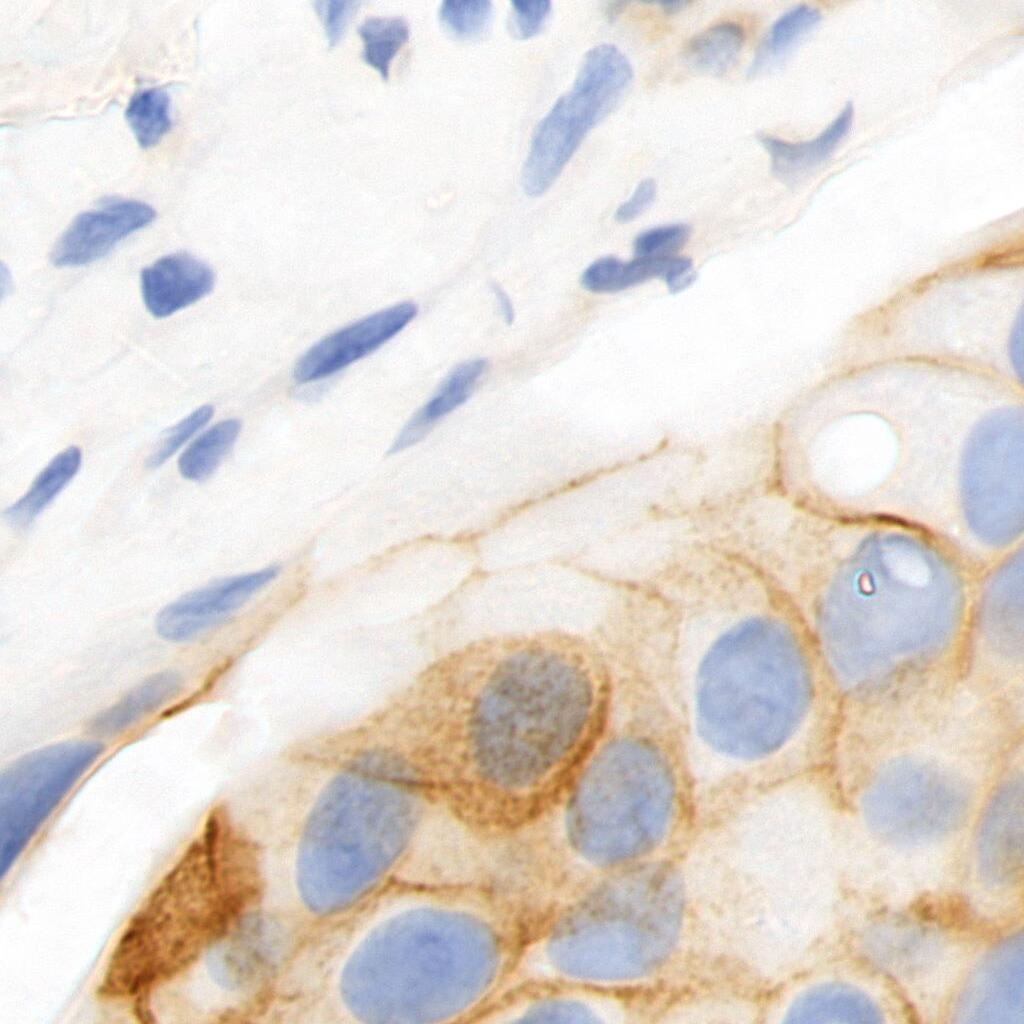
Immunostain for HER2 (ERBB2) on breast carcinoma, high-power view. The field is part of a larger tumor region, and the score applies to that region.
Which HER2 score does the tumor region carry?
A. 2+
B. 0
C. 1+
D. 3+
A. 2+